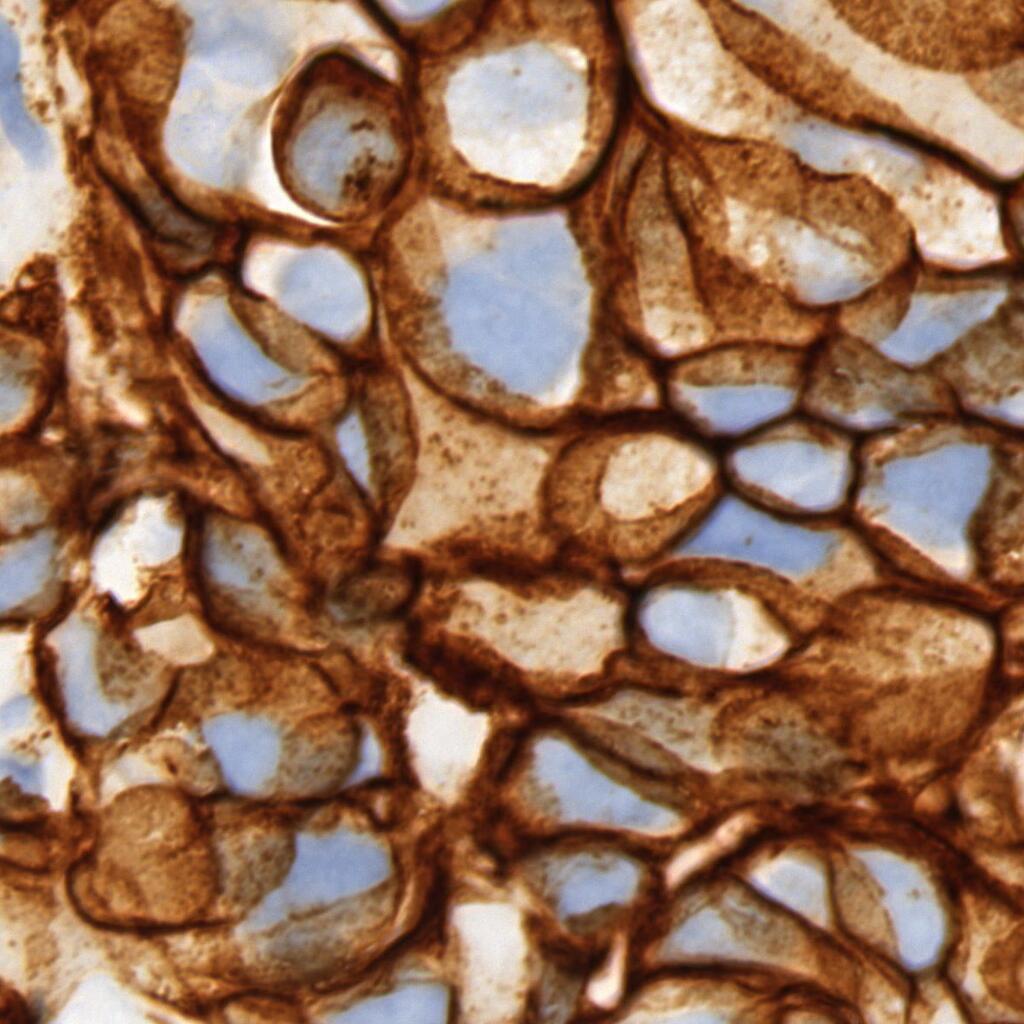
HER2 immunohistochemistry of breast cancer at high magnification.
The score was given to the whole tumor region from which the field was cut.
{"region_her2_ihc_score": "3+", "interpretation": "positive"}